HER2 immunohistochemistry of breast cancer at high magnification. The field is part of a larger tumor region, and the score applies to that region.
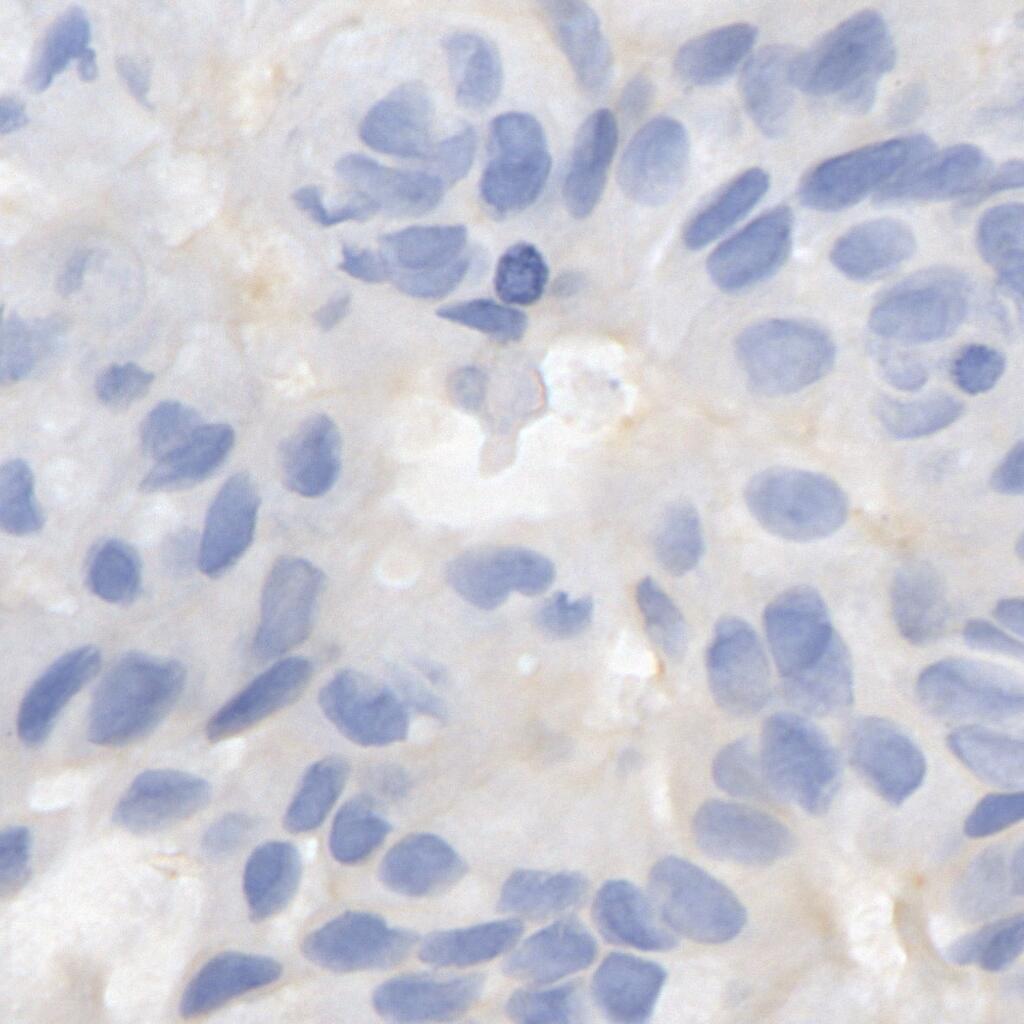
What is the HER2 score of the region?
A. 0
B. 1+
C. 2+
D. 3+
A. 0